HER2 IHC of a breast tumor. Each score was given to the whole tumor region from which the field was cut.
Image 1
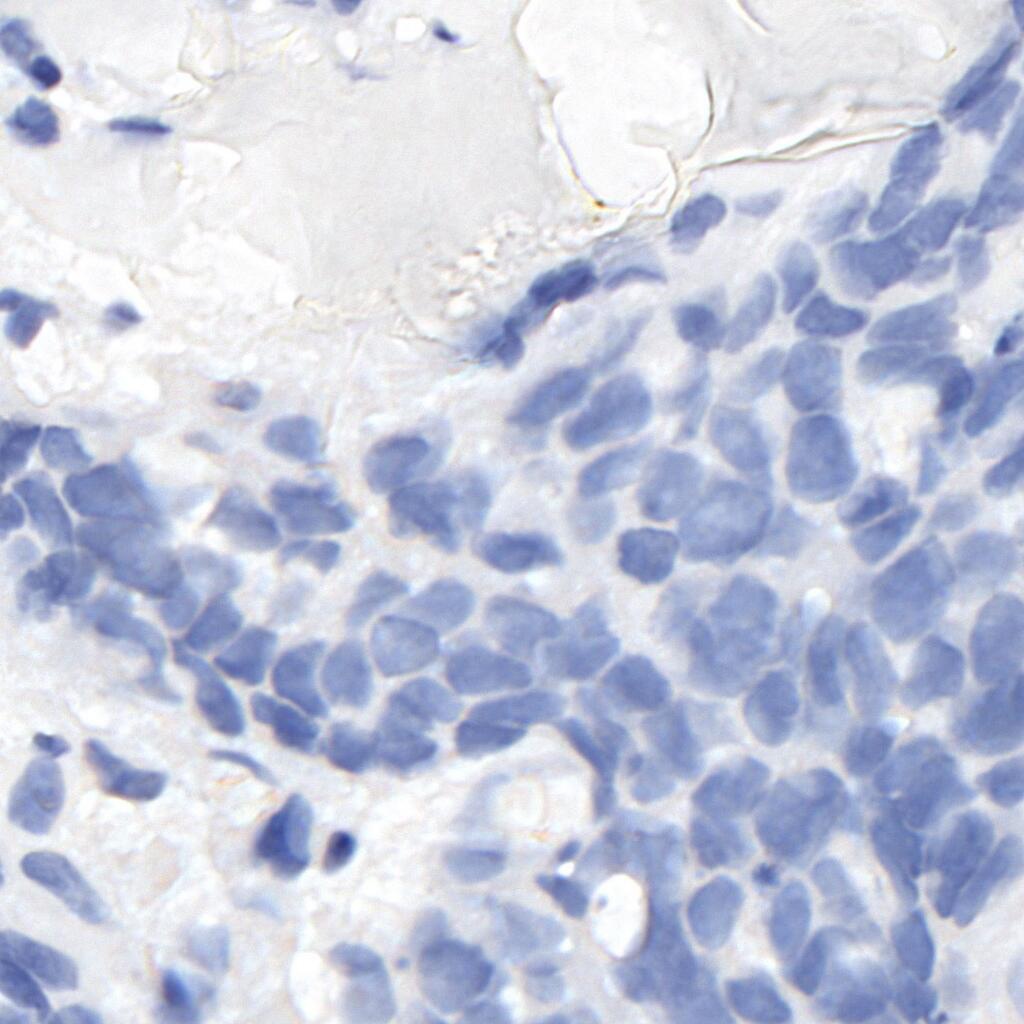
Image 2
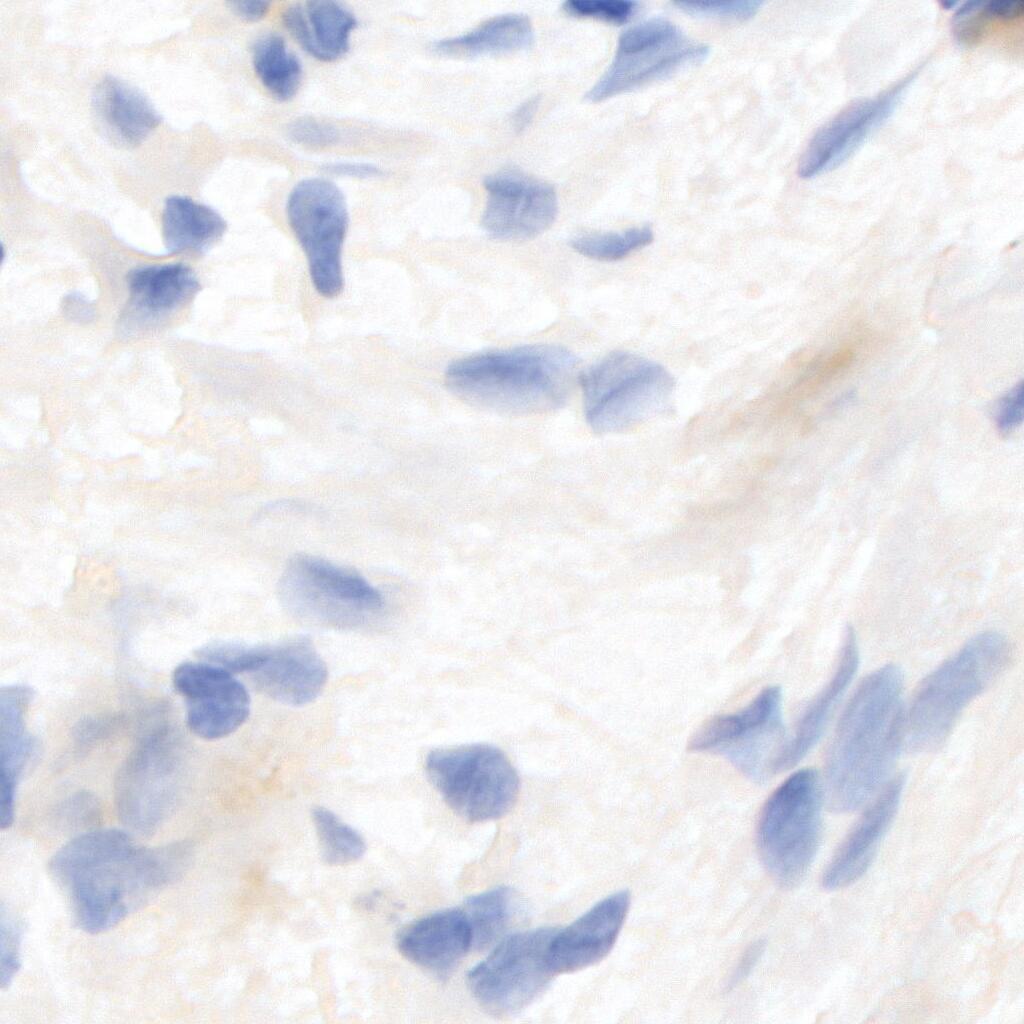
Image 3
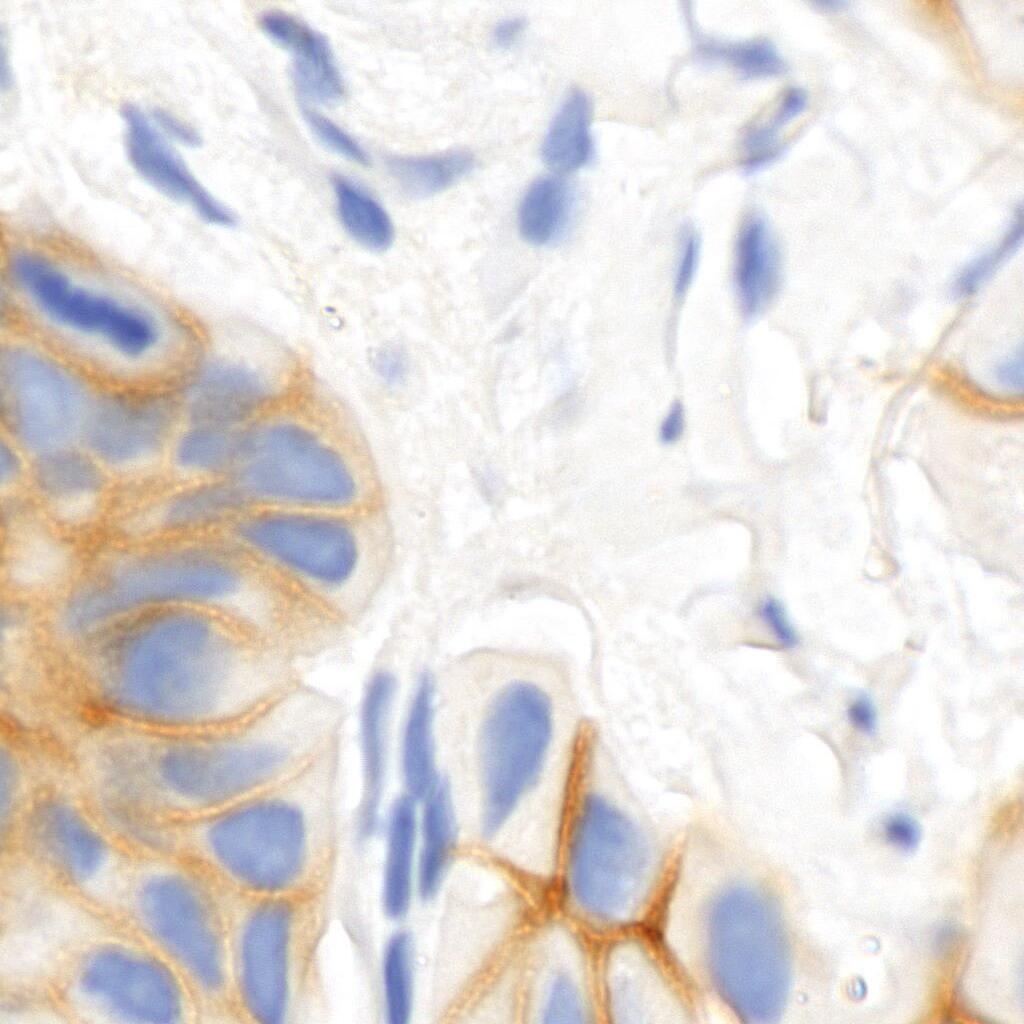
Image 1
IHC score of the tumor region: 0
Interpretation: negative
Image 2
IHC score of the tumor region: 1+
Interpretation: negative
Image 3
Region's HER2 IHC score: 2+
Interpretation: equivocal